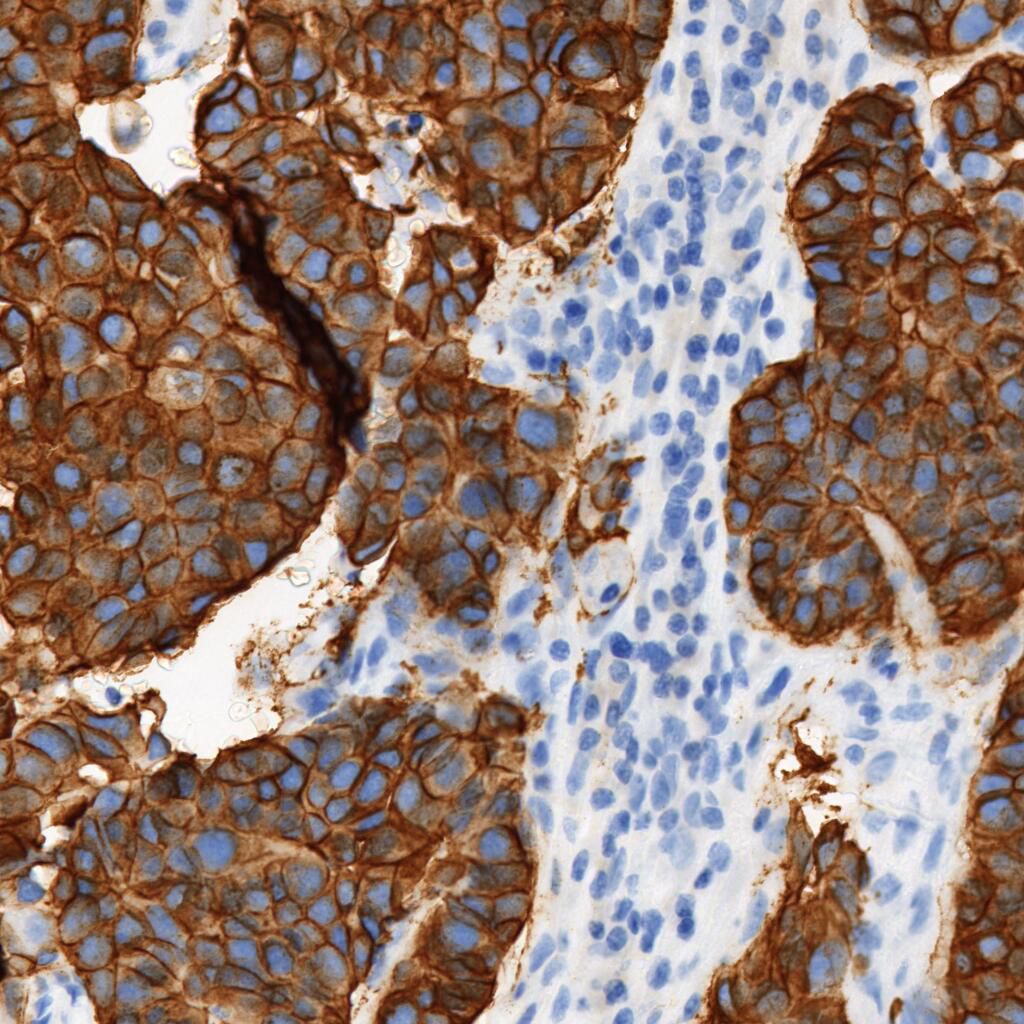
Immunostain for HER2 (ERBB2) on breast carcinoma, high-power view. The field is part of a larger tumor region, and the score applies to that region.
The region scores 3+, which is positive.